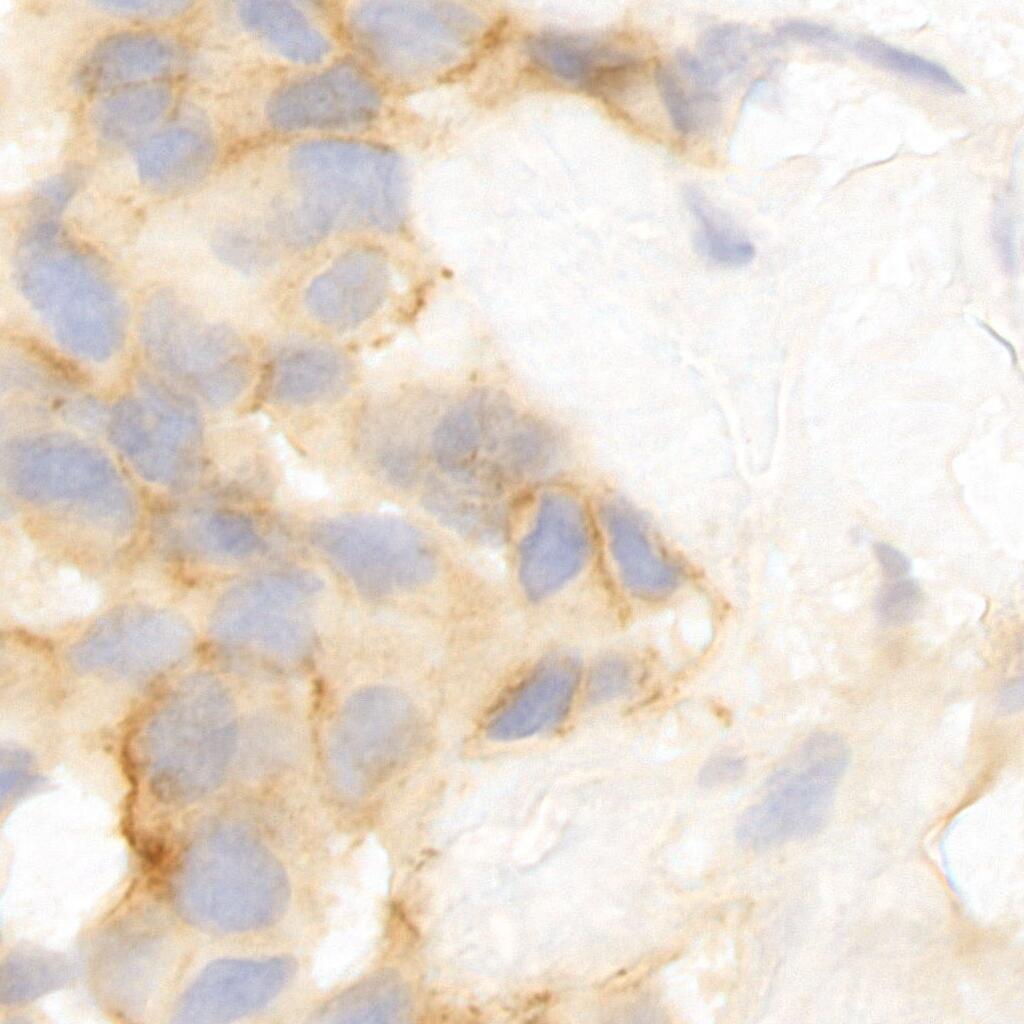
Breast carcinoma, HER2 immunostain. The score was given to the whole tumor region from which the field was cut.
Region's HER2 IHC score: 1+
Interpretation: negative